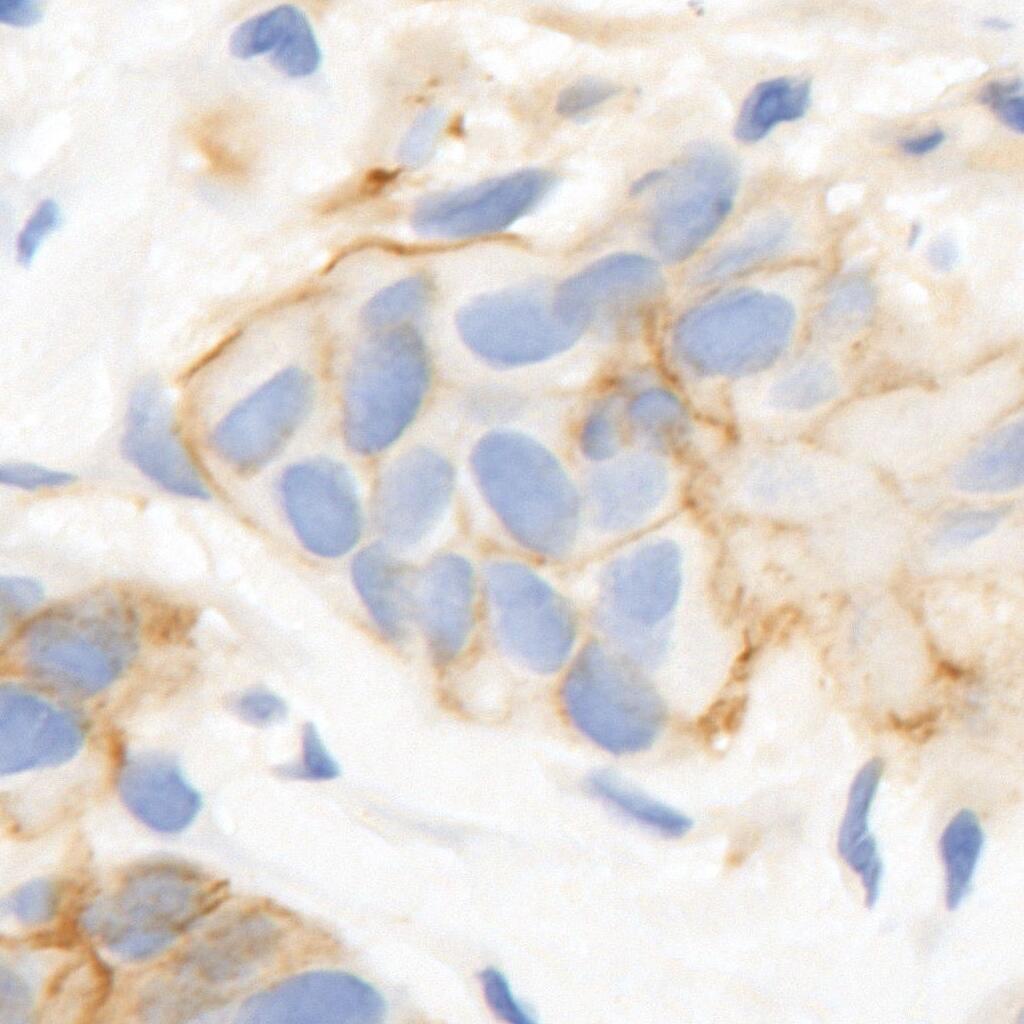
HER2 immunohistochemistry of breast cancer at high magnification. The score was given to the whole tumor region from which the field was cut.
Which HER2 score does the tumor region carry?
HER2 score of the region: 1+ (negative).